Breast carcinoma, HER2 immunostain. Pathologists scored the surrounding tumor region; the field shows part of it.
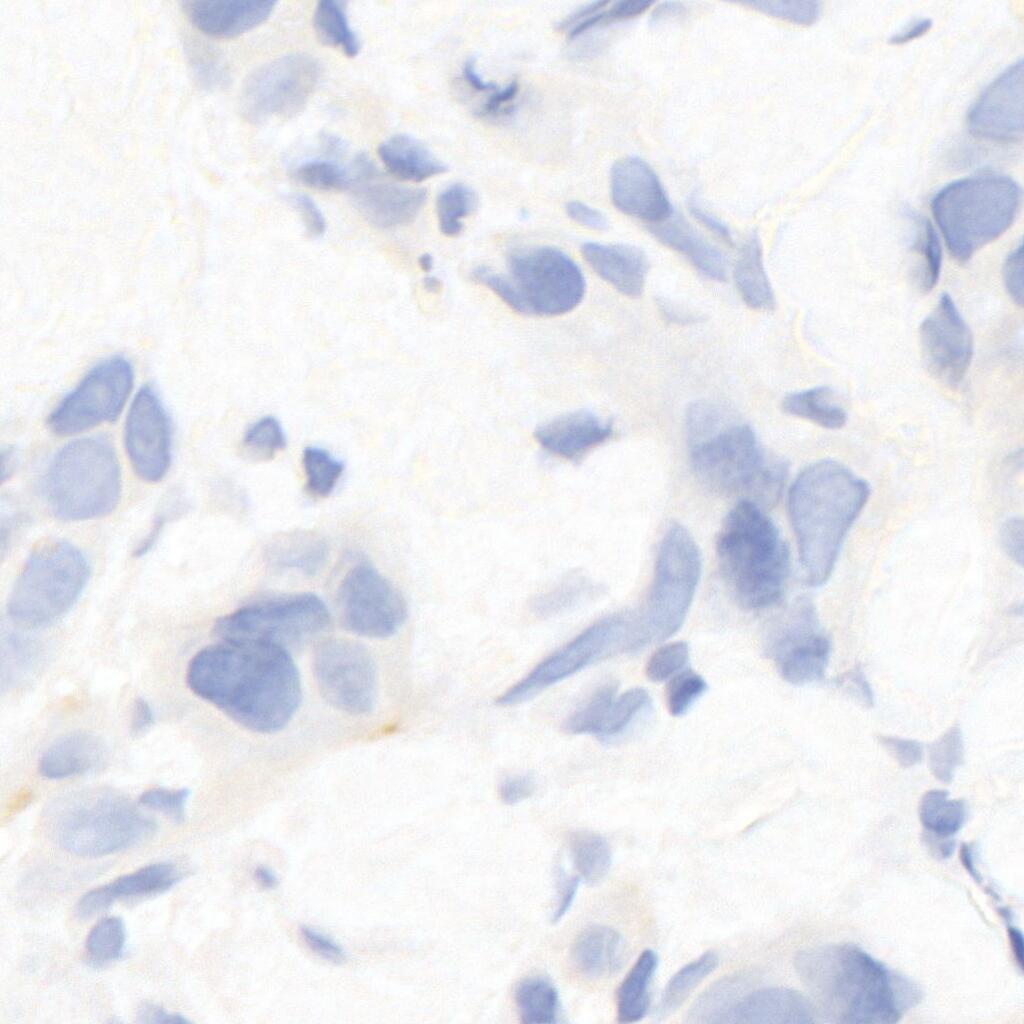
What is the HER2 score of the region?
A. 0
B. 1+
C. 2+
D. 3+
A. 0